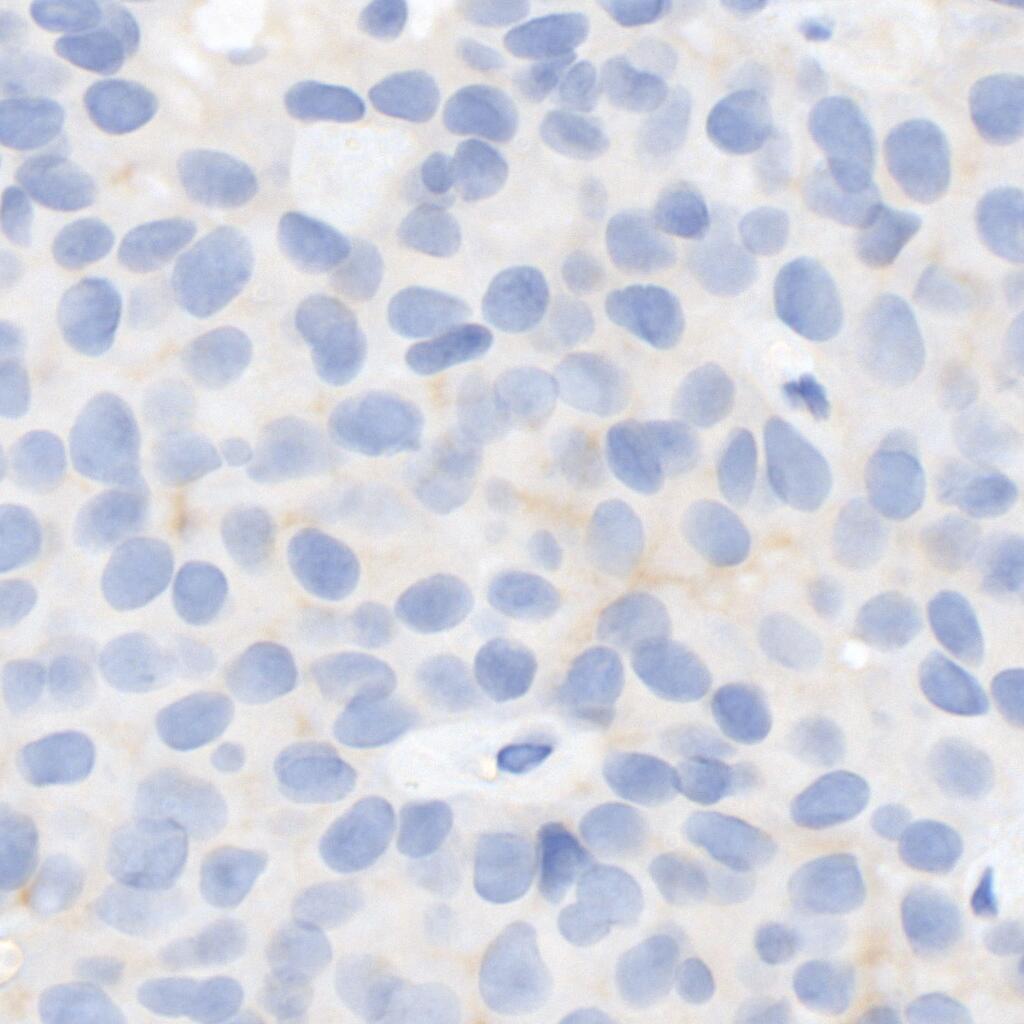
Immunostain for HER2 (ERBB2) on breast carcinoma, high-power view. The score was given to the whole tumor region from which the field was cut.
Region's HER2 IHC score: 0
Interpretation: negative